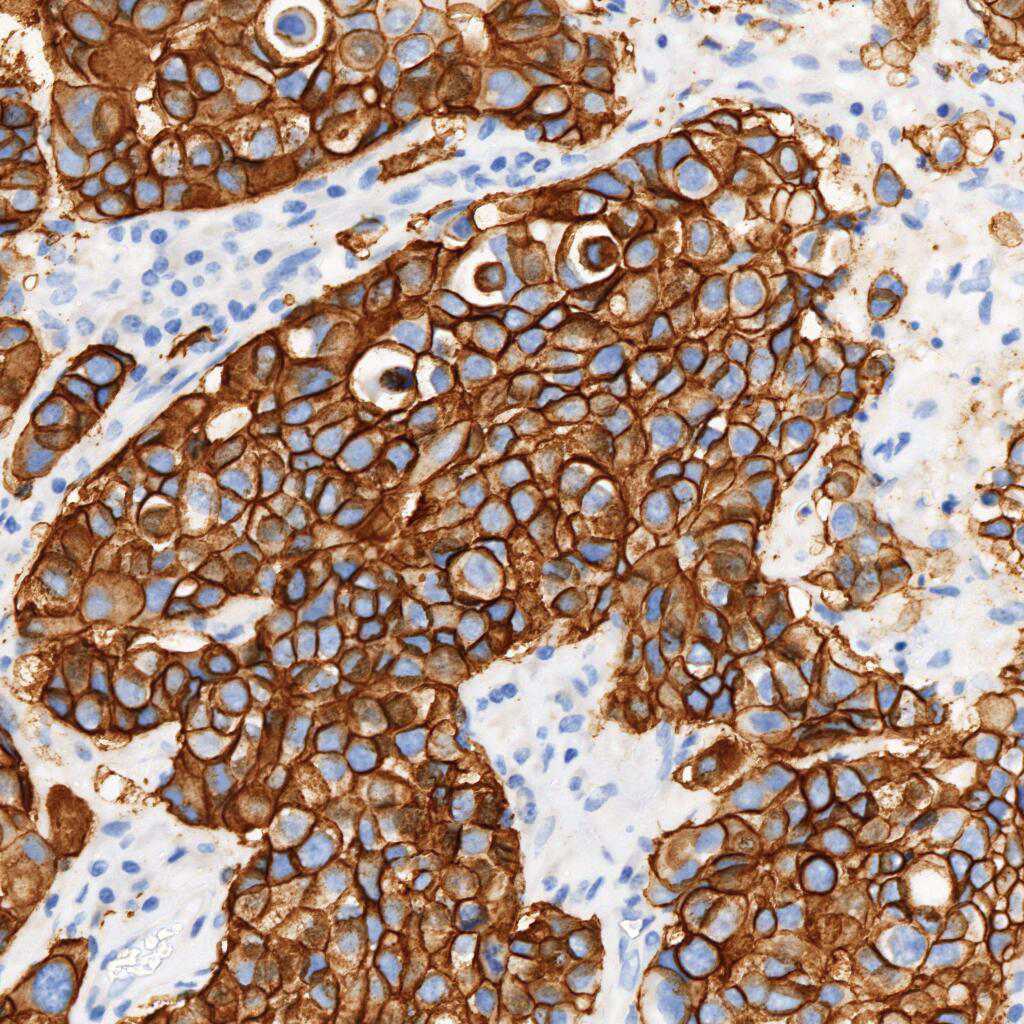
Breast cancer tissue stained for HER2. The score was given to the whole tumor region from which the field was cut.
Region's HER2 IHC score: 3+ (positive).